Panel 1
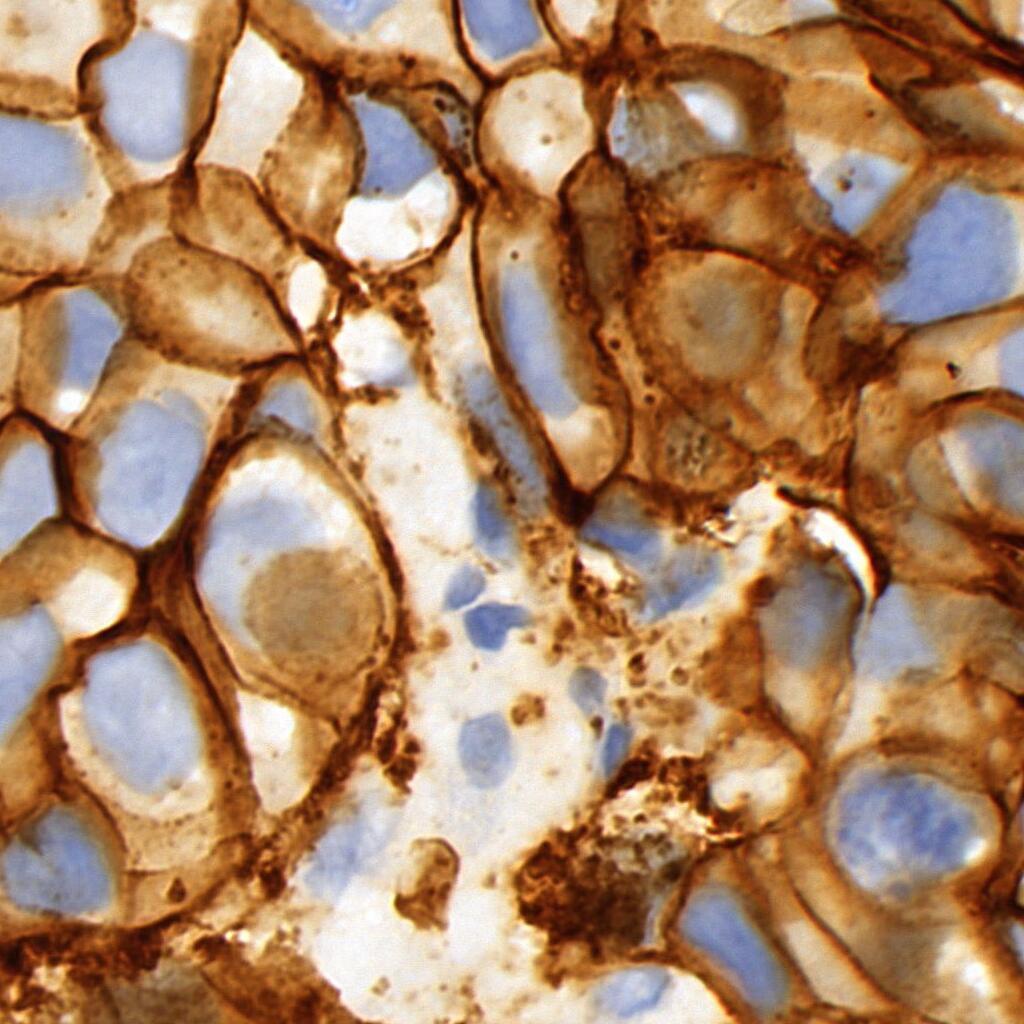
Breast carcinoma, HER2 immunostain.
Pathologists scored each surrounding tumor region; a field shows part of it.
{"region_her2_score": "3+", "interpretation": "positive"}
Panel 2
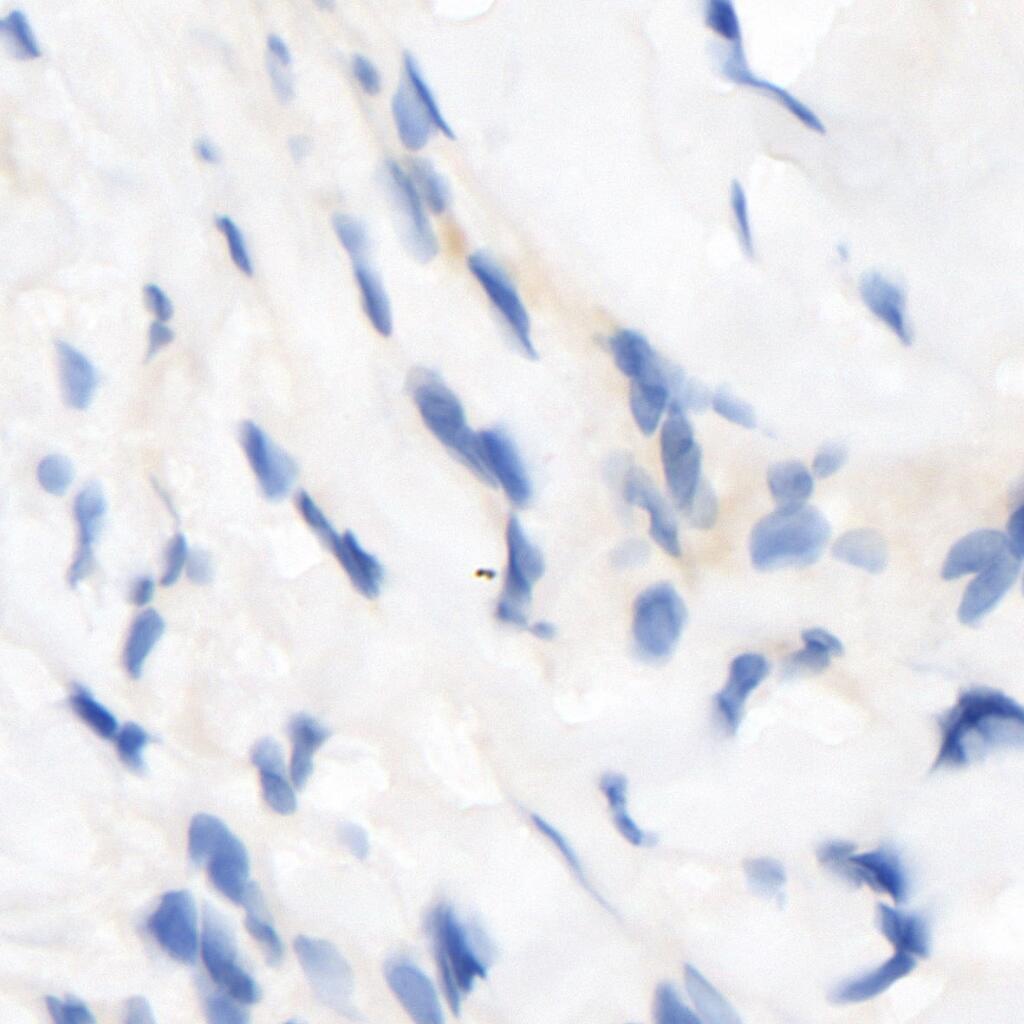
{"region_her2_ihc_score": "0", "interpretation": "negative"}